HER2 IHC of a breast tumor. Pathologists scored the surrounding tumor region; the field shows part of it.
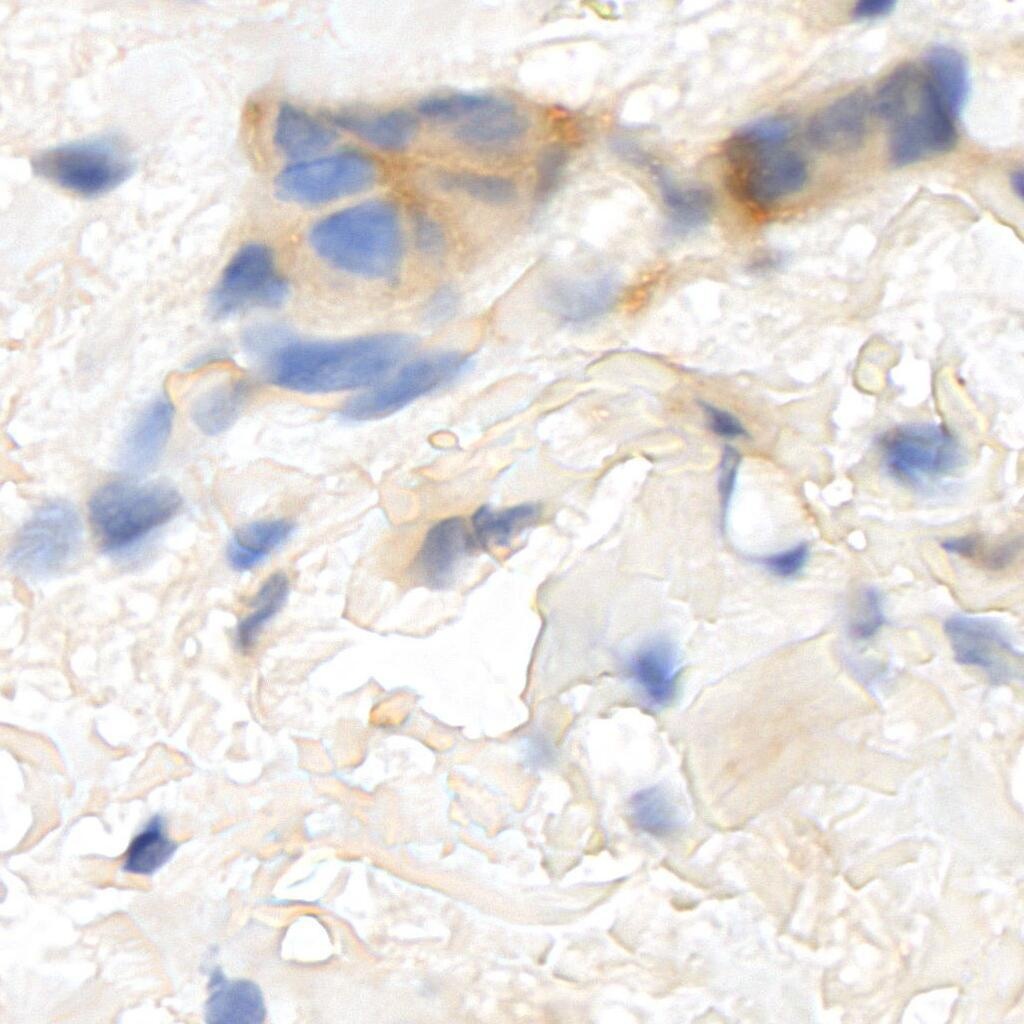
The region scores 0, which is negative.